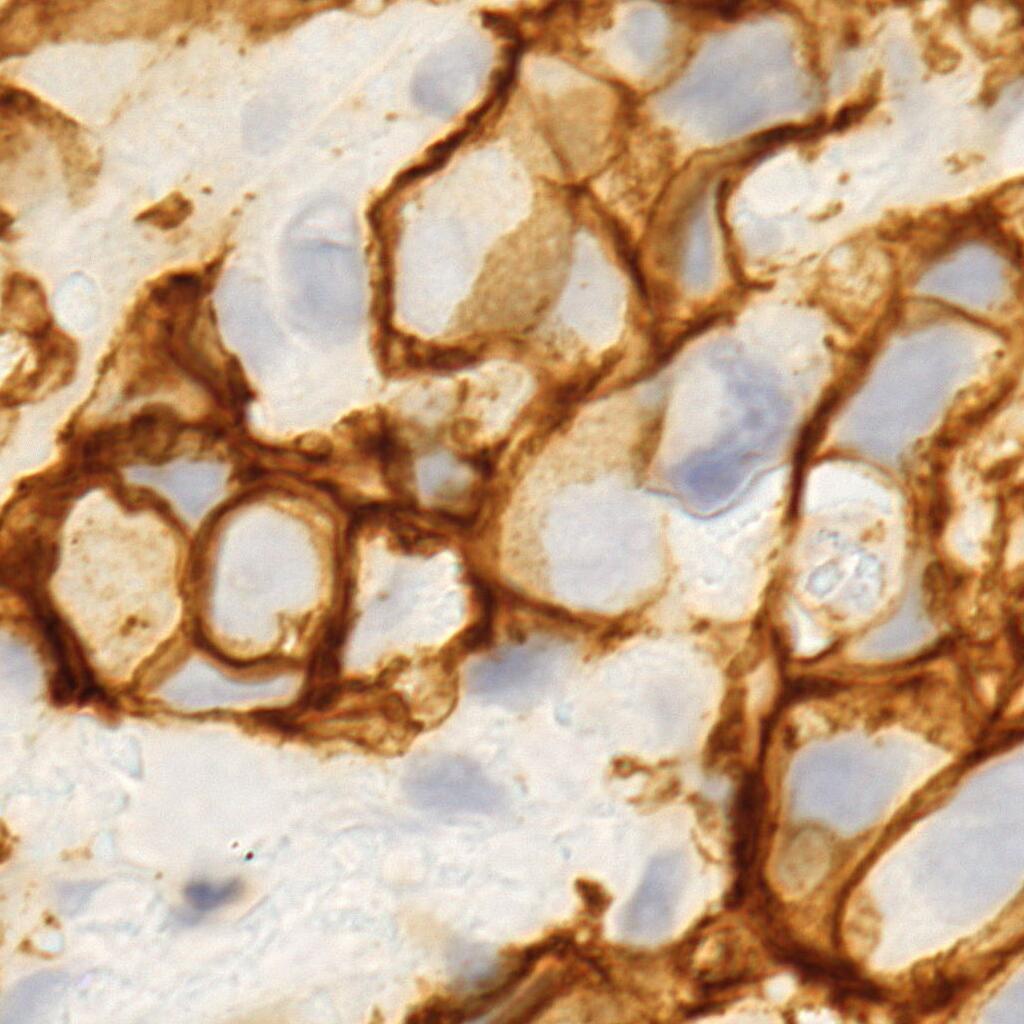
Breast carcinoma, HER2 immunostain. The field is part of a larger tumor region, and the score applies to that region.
The region scores 3+, which is positive. One field does not decide a patient's score, which is read over all tumor cells in the specimen.